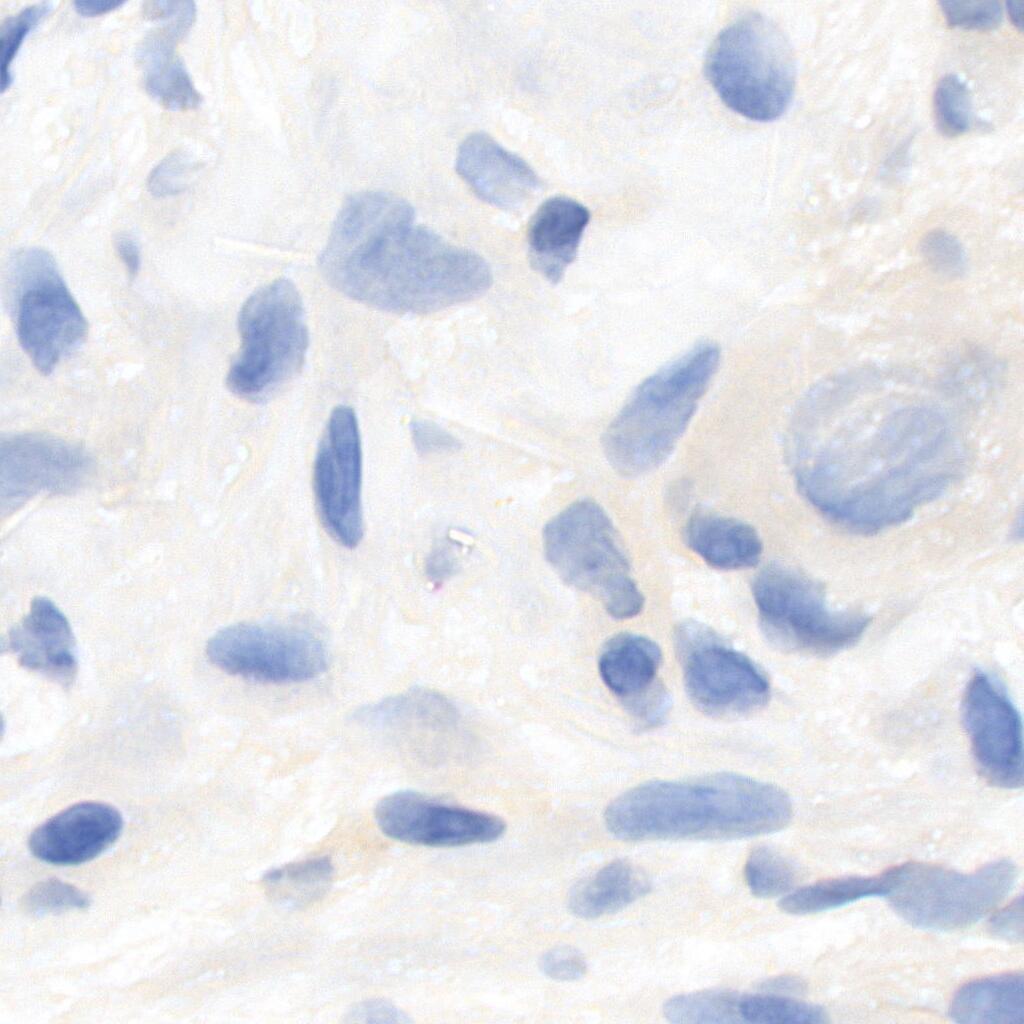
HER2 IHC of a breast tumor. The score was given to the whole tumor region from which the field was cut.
{"region_her2_score": "0", "interpretation": "negative"}